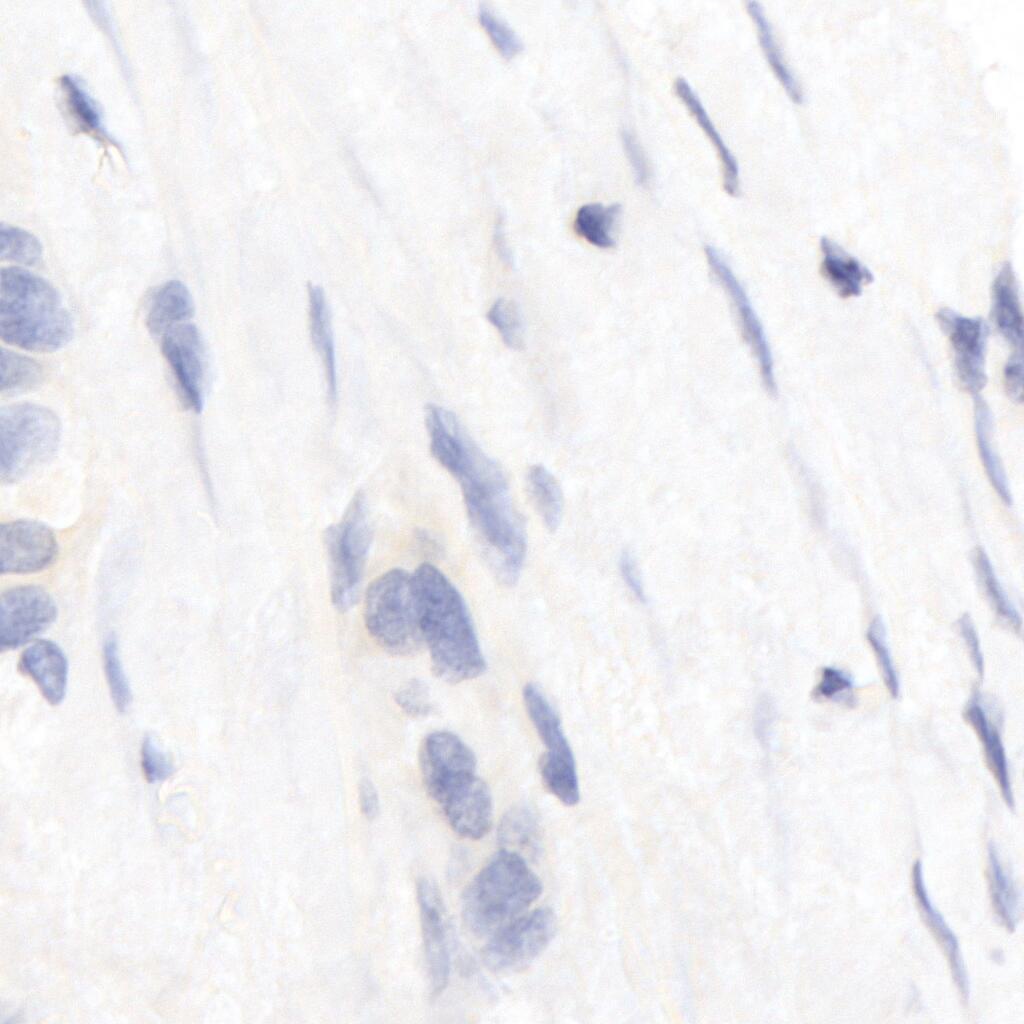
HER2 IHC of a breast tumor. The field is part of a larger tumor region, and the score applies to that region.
The region scores 0, which is negative.